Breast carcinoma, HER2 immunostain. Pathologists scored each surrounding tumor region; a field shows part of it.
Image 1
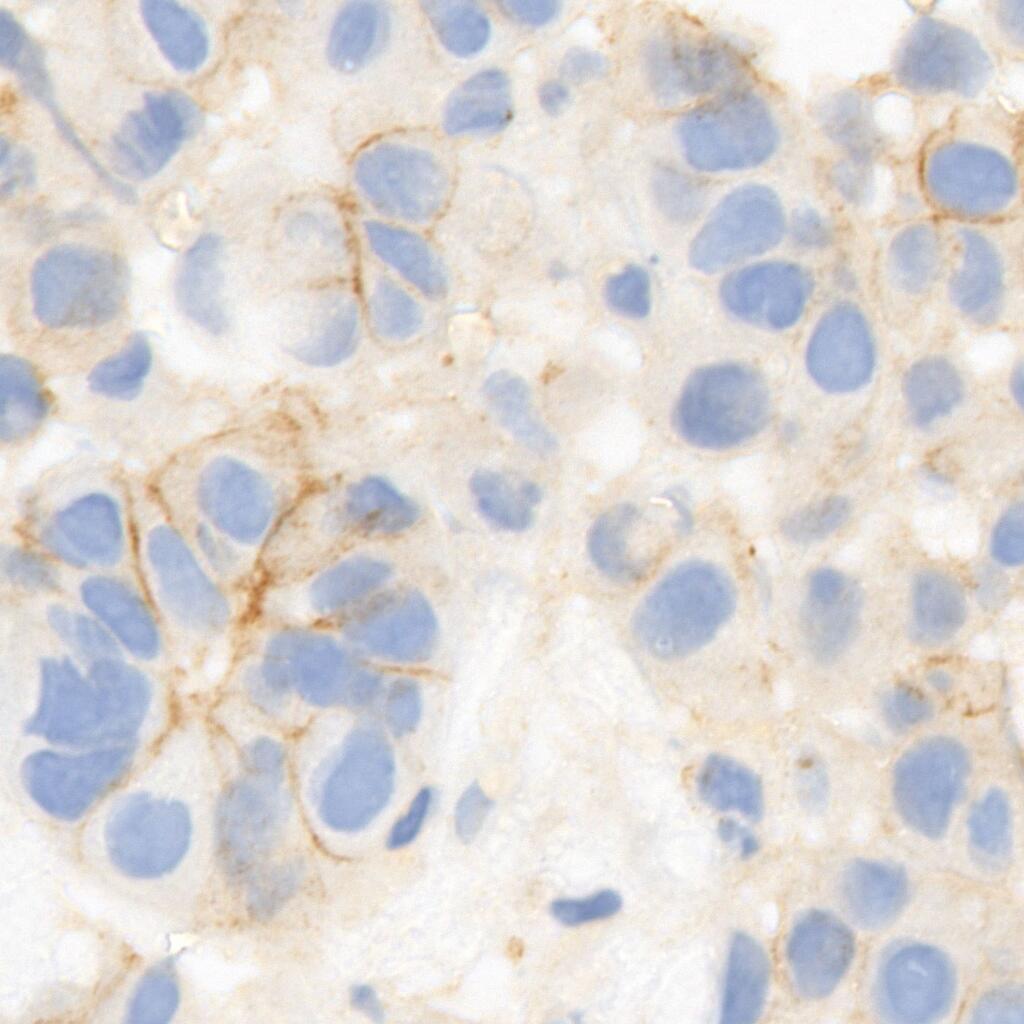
The region scores 1+, a score defined as faint or weak, incomplete membrane staining. The result is negative.
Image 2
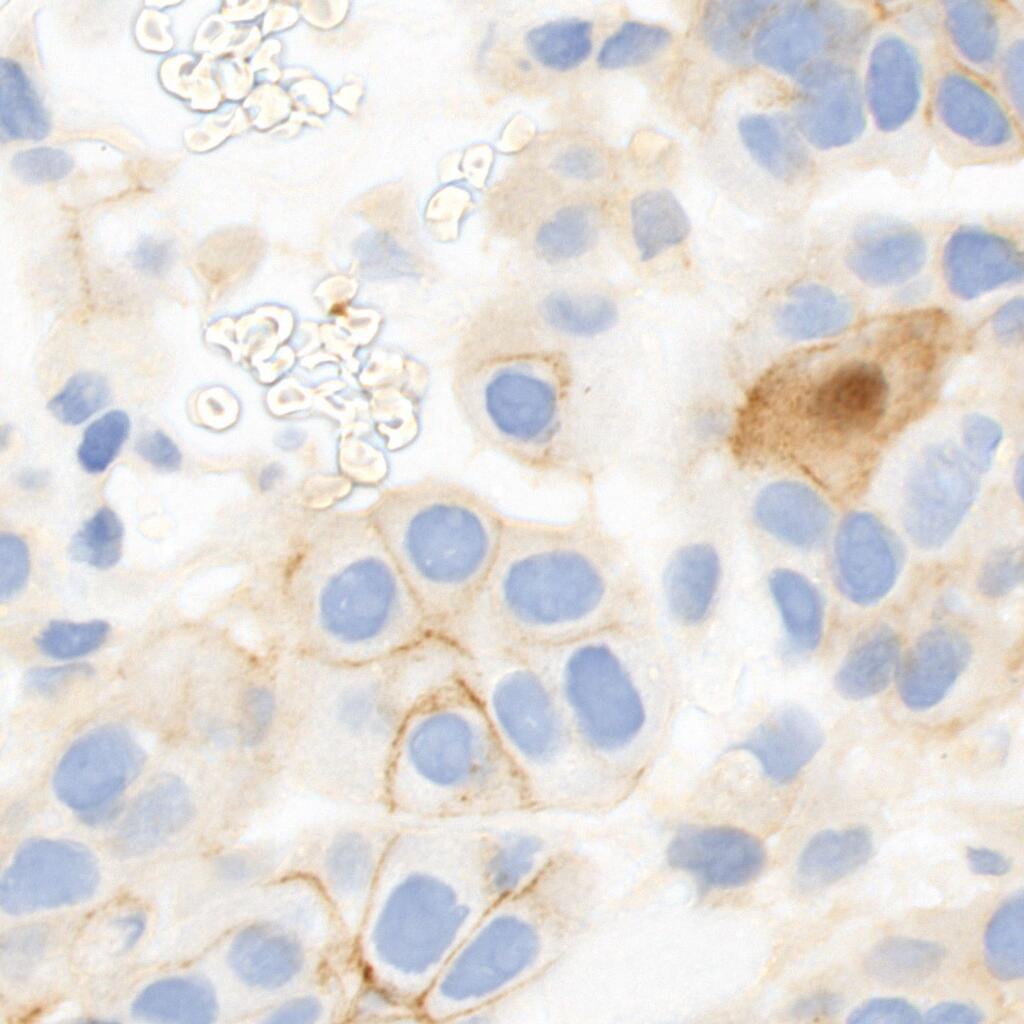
The region scores 1+, which is negative.
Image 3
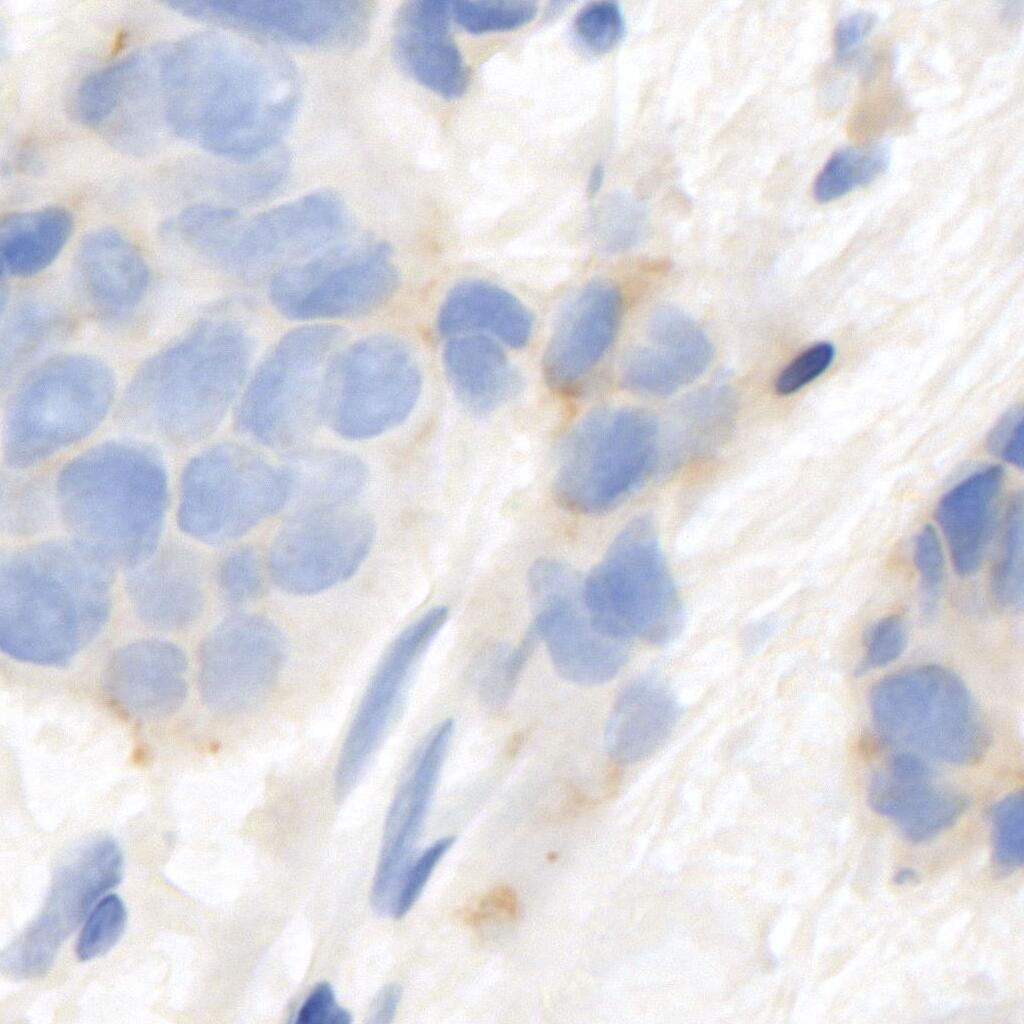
The region scores 1+, which is negative.
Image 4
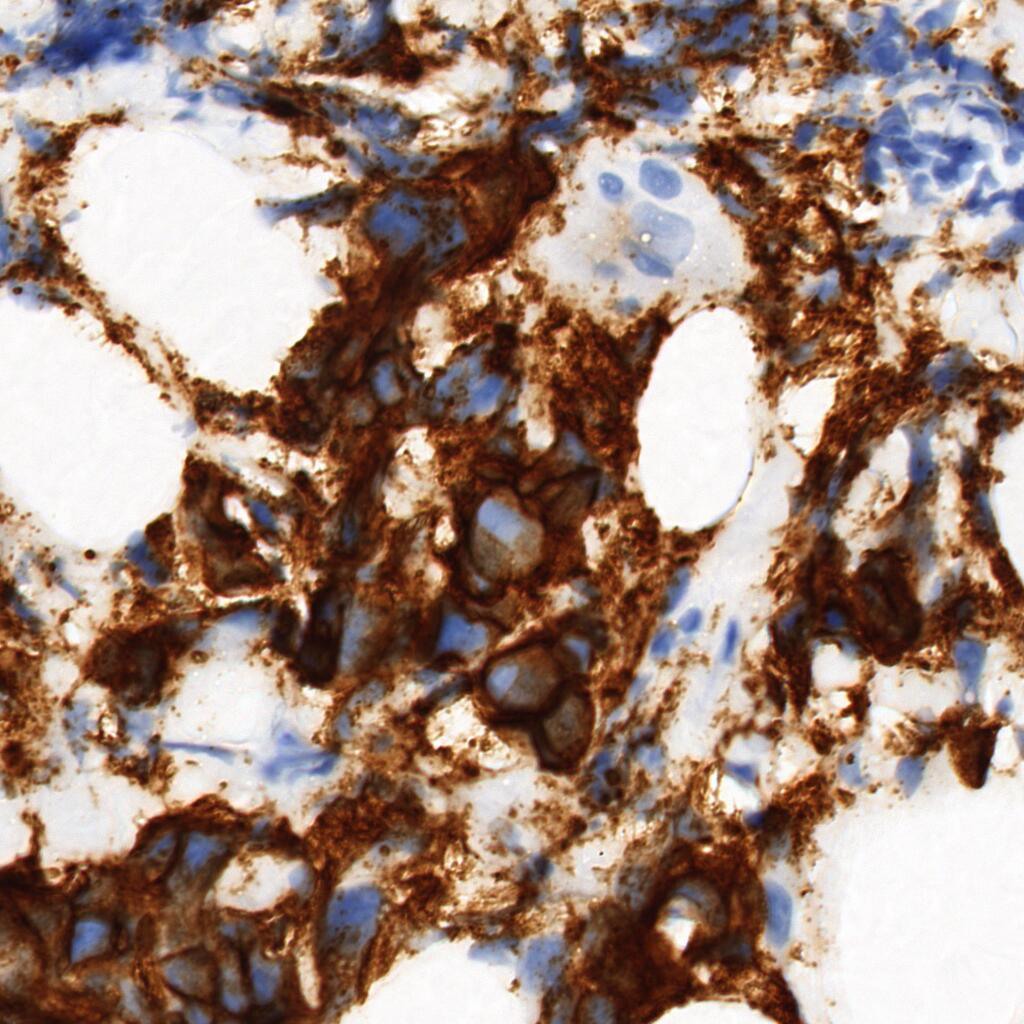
The region scores 3+, a score defined as strong, complete circumferential membrane staining in more than 10% of tumor cells. The result is positive.